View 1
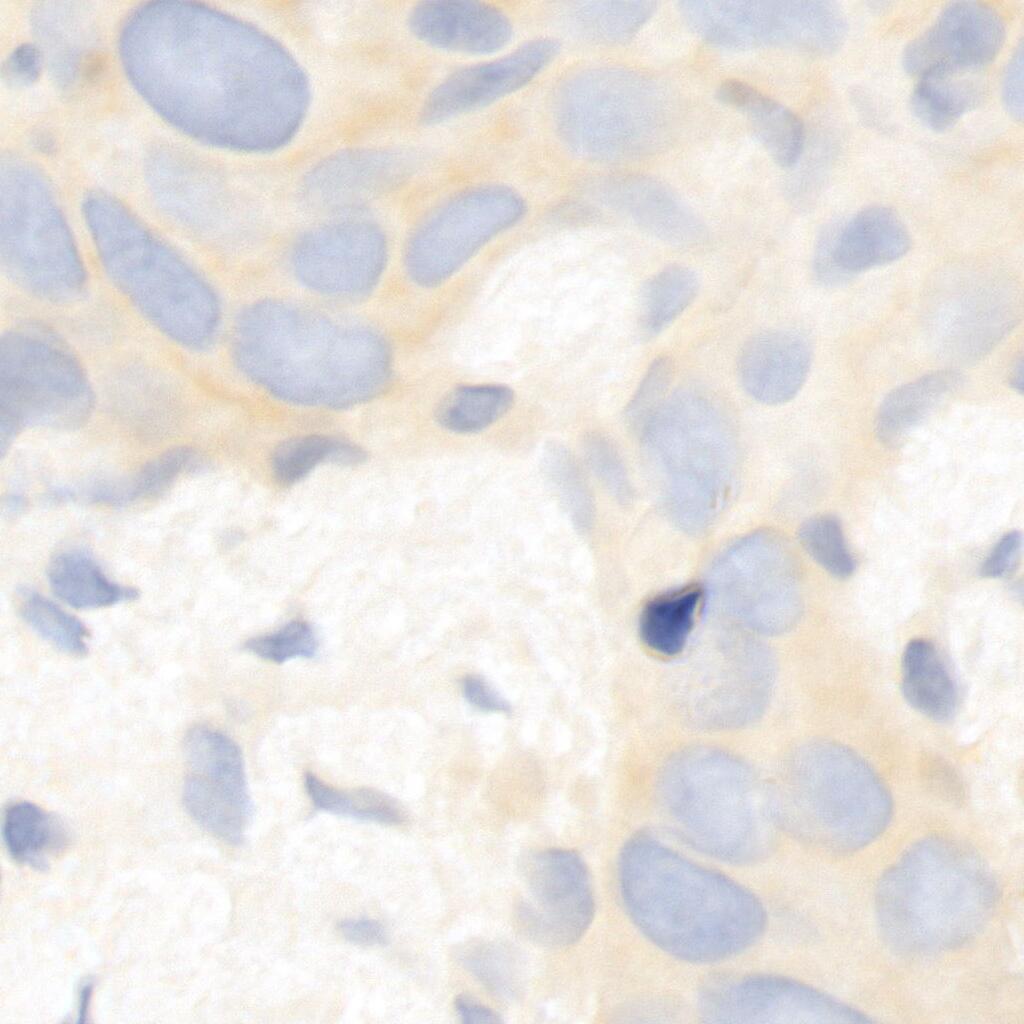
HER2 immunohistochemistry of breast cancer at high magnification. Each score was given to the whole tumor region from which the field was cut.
{"region_her2_ihc_score": "1+", "interpretation": "negative"}
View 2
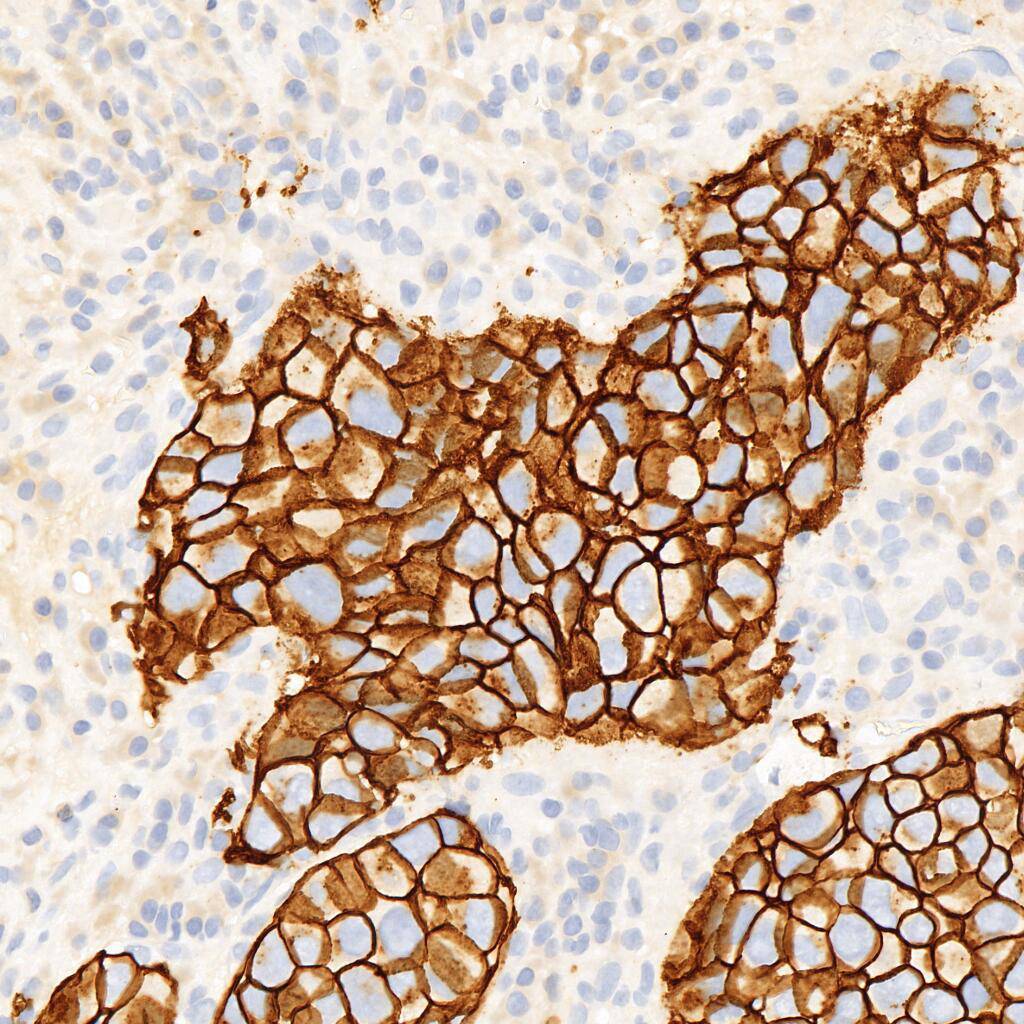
{"region_her2_ihc_score": "3+", "interpretation": "positive"}
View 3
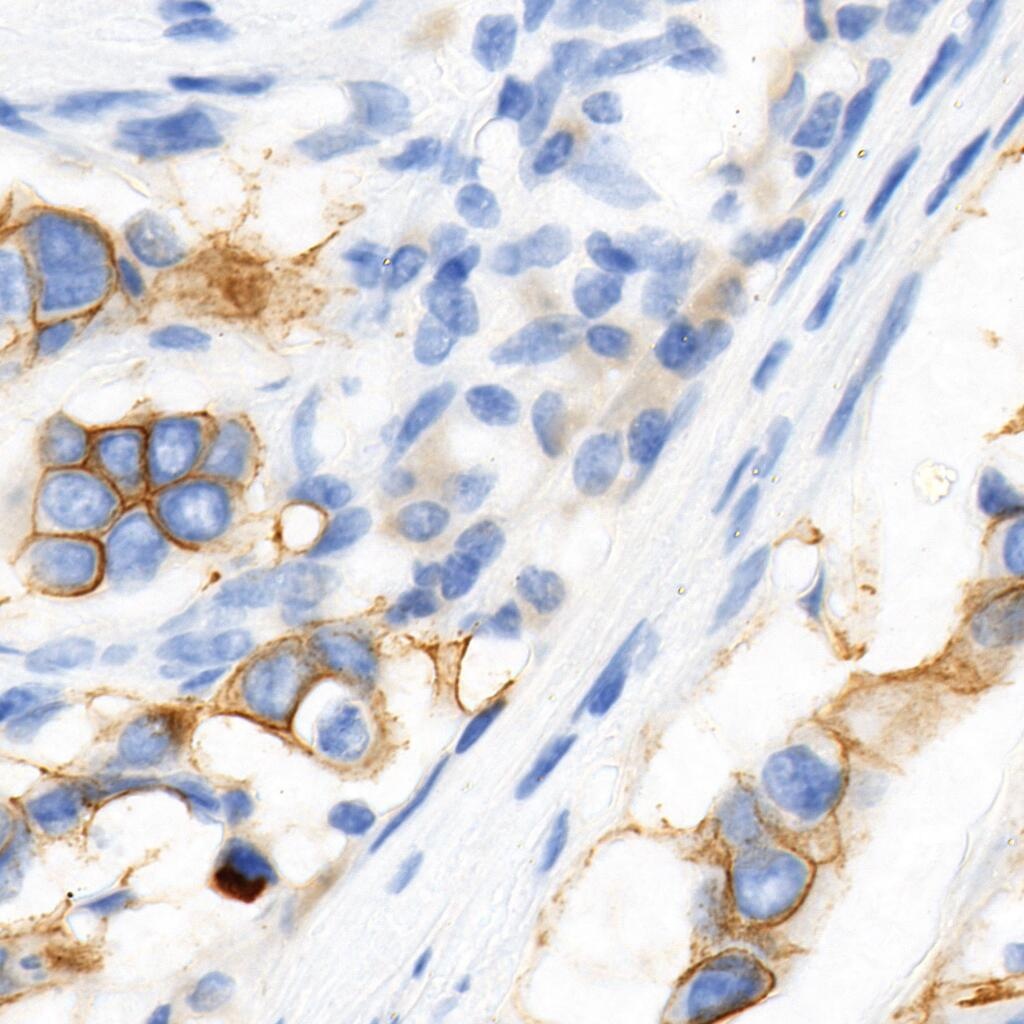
{"region_her2_ihc_score": "2+", "interpretation": "equivocal"}
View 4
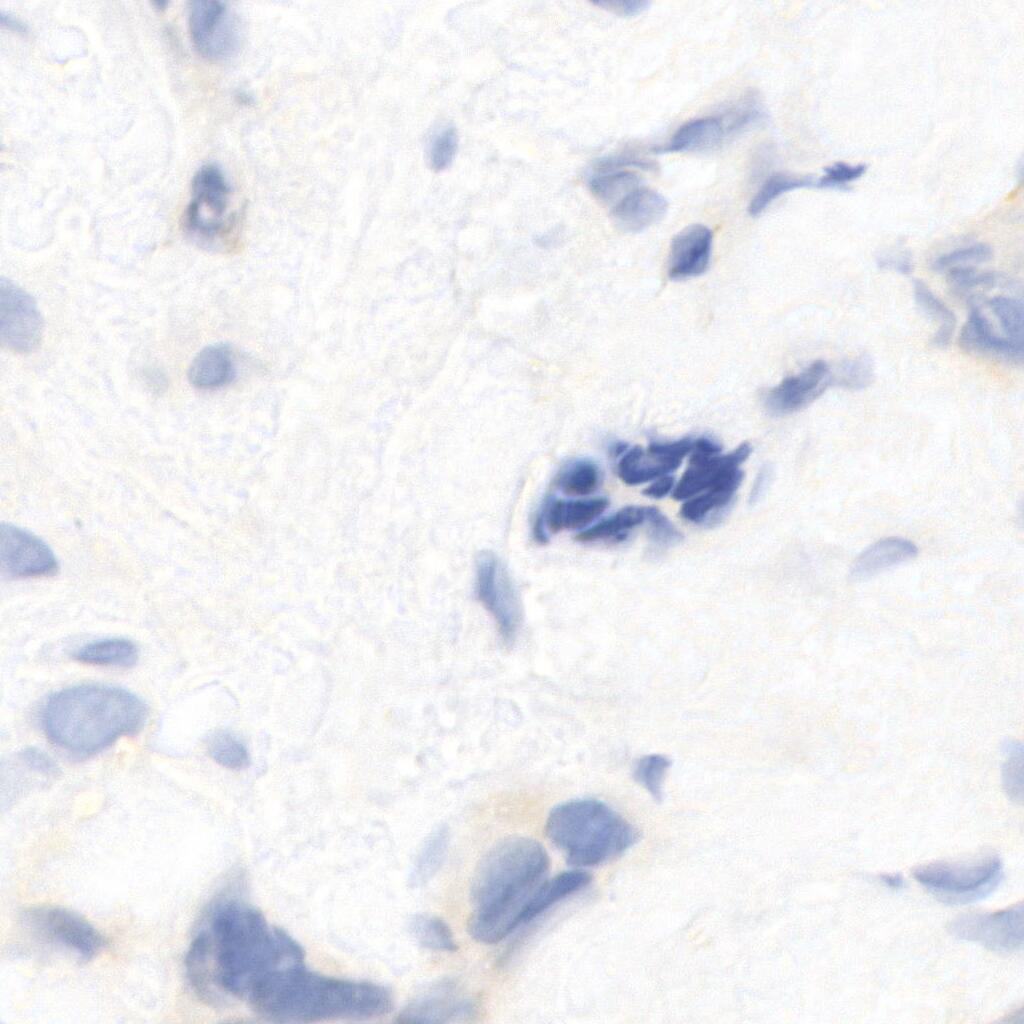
{"region_her2_ihc_score": "0", "interpretation": "negative"}